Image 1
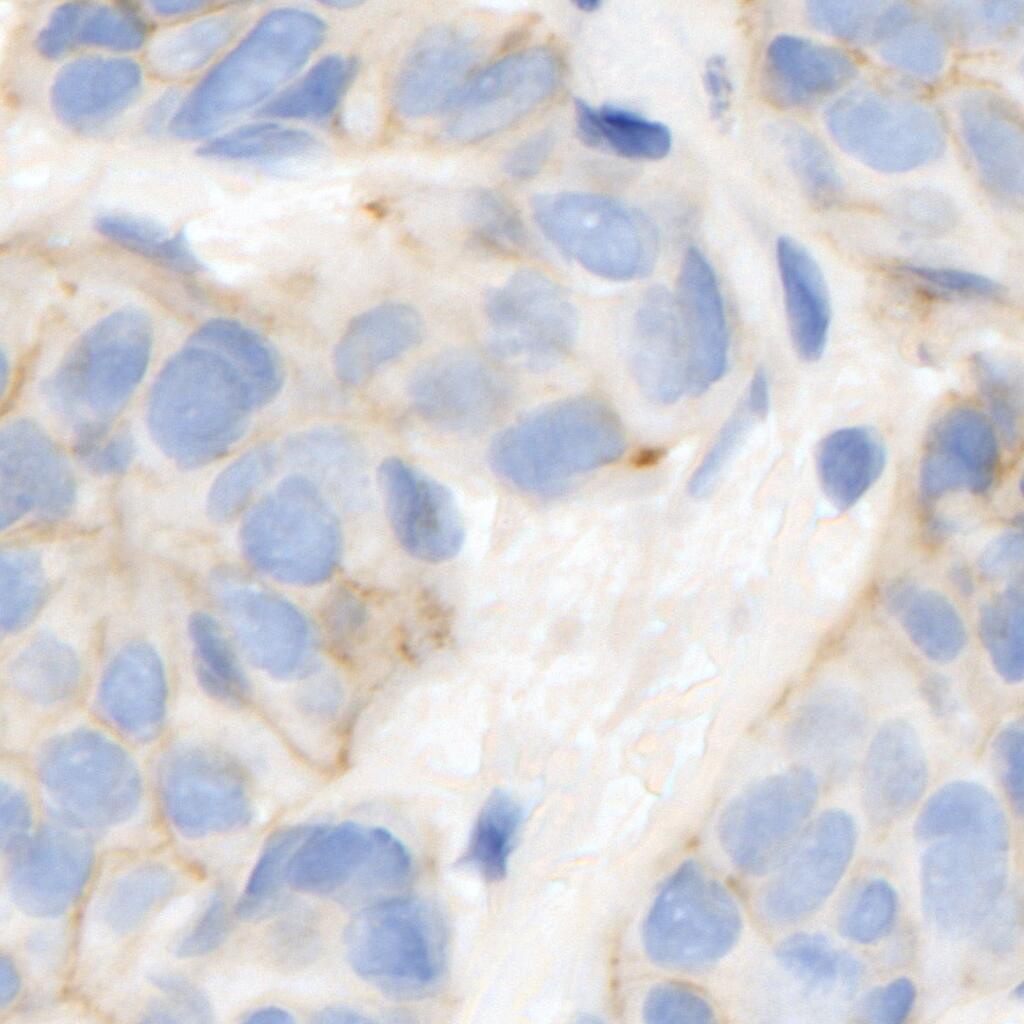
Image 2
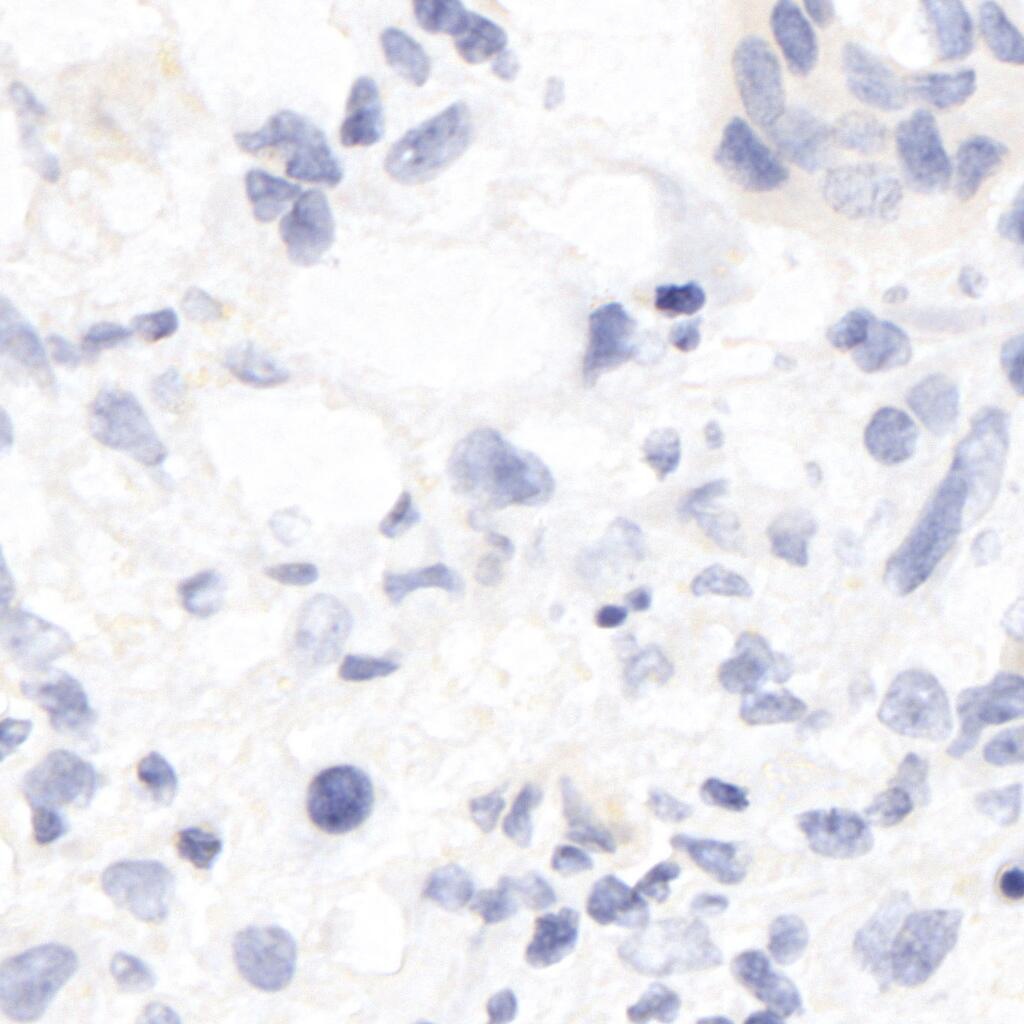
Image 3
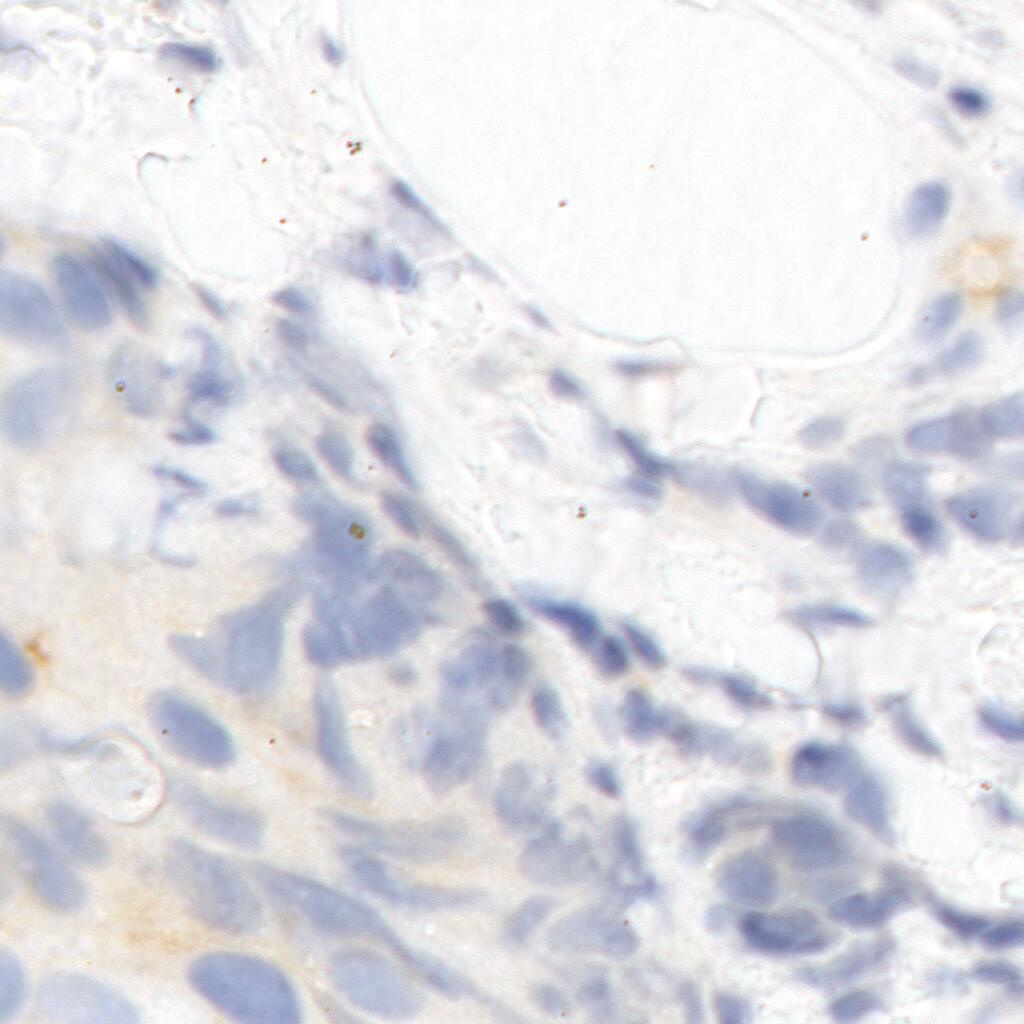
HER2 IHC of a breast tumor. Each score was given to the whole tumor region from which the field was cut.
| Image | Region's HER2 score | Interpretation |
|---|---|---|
| 1 | 1+ | negative |
| 2 | 0 | negative |
| 3 | 0 | negative |